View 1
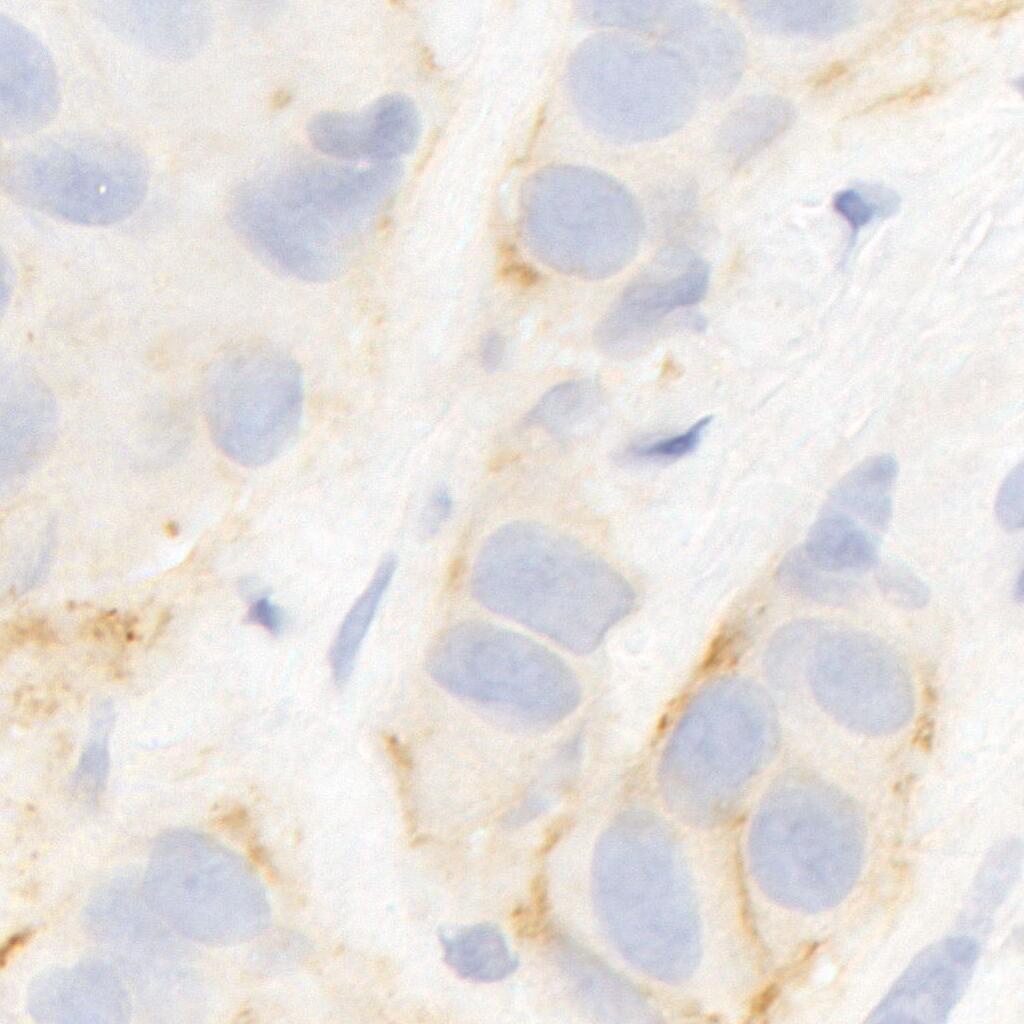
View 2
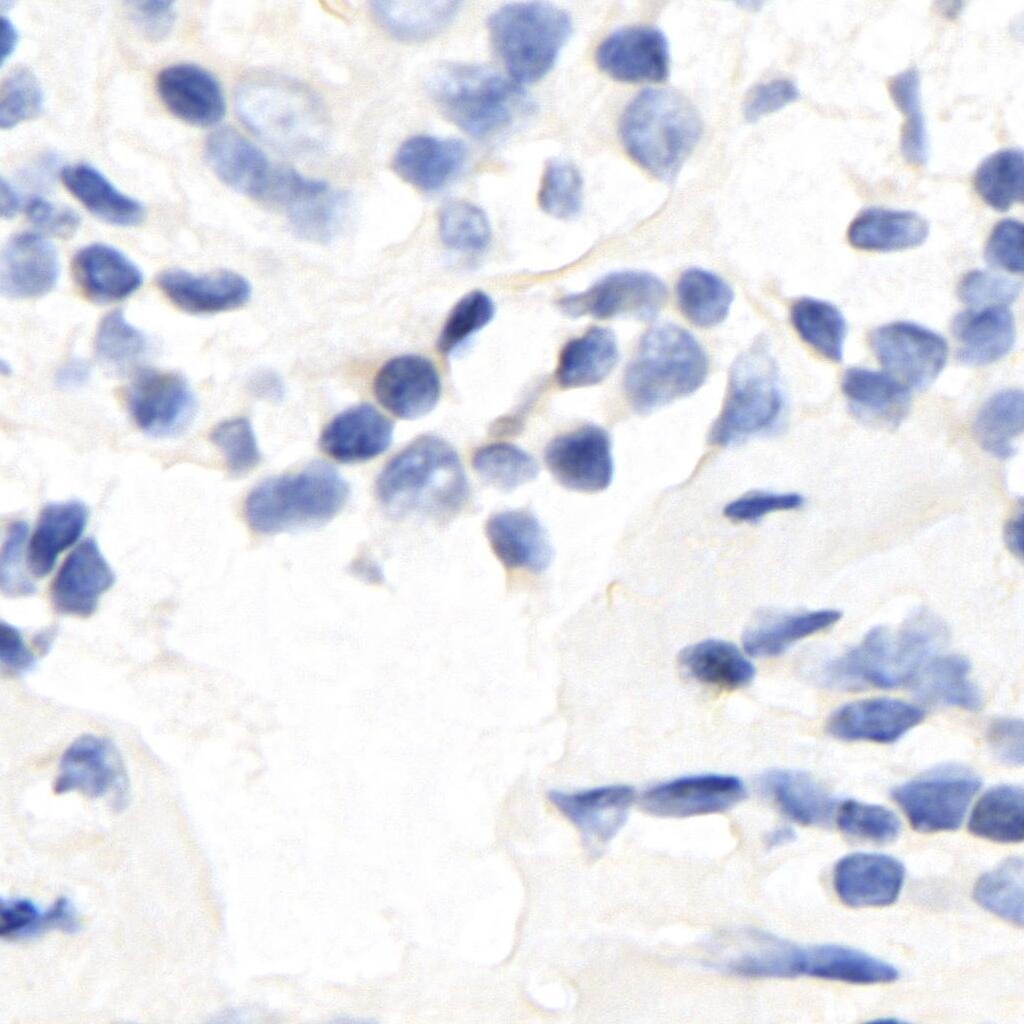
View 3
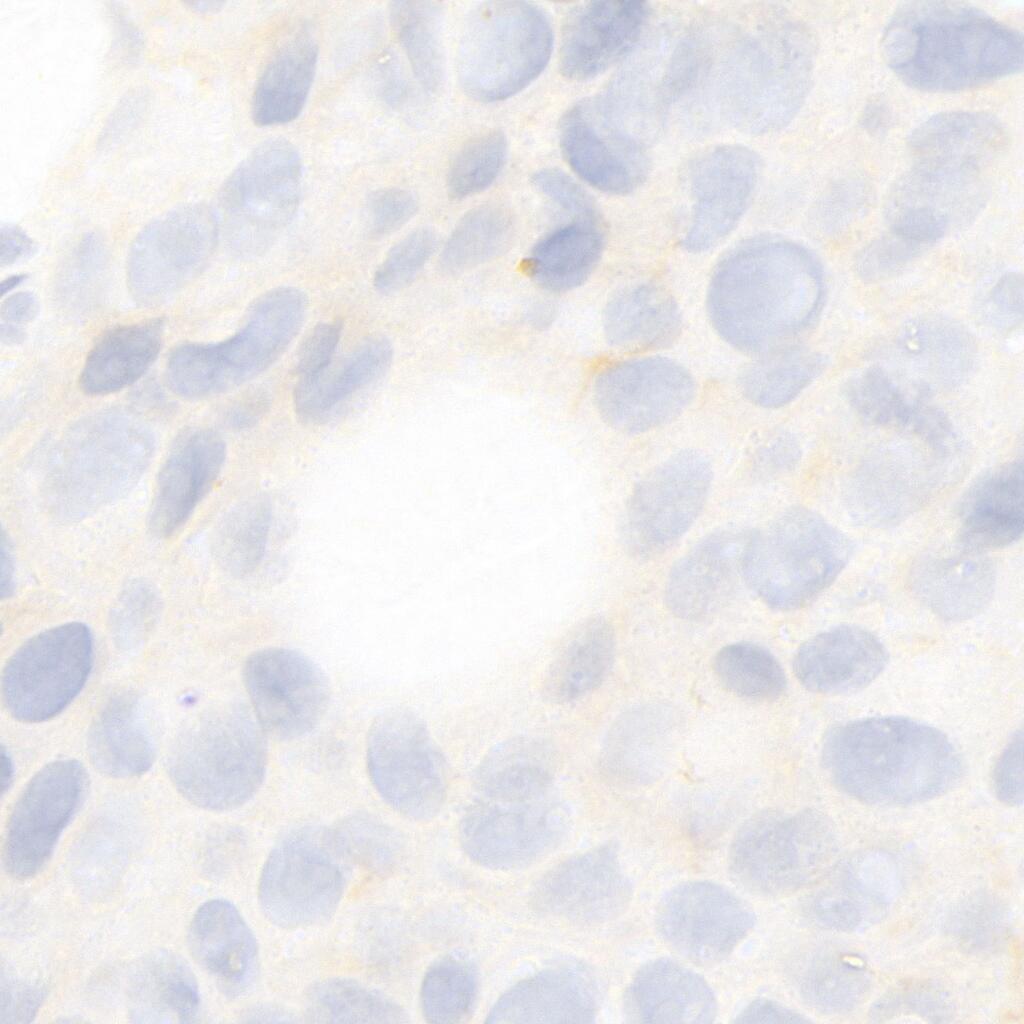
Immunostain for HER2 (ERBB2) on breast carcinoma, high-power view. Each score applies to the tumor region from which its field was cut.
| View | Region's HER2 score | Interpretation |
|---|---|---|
| 1 | 1+ | negative |
| 2 | 0 | negative |
| 3 | 0 | negative |